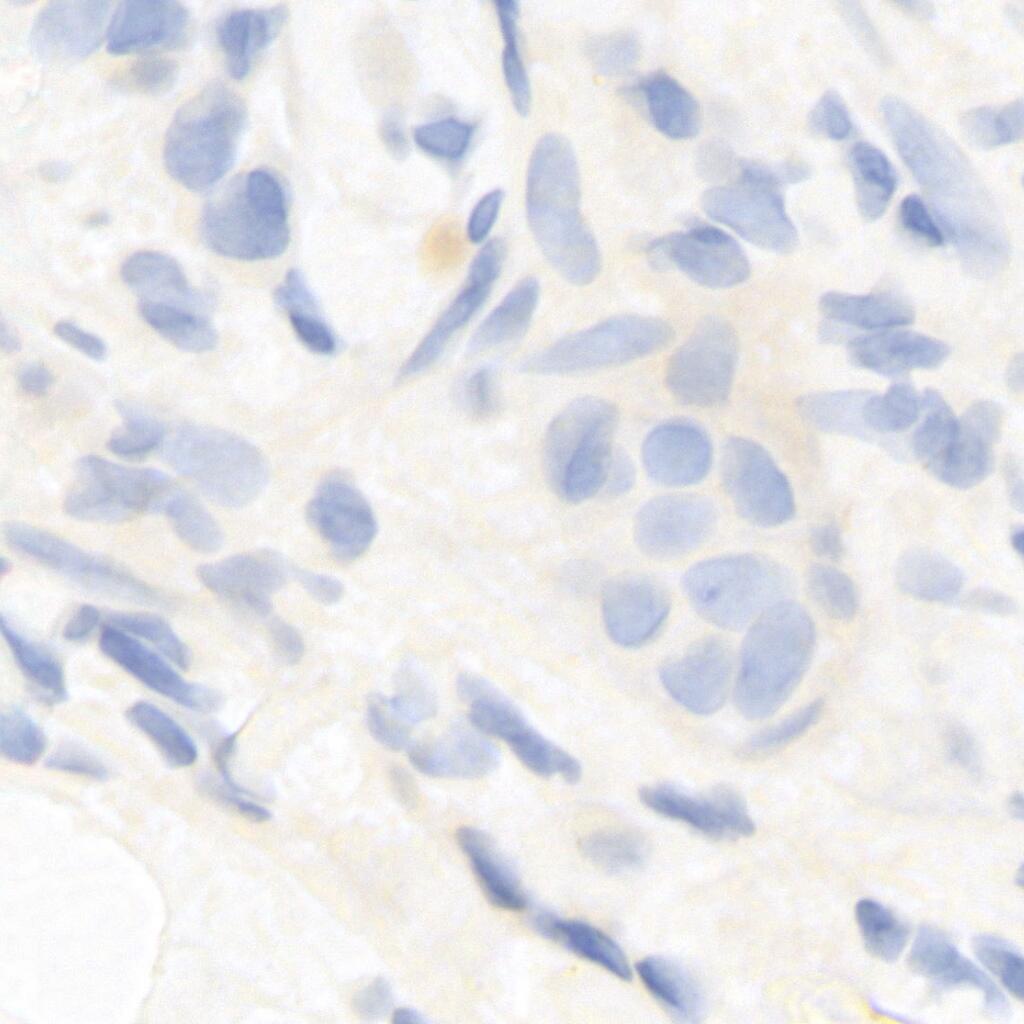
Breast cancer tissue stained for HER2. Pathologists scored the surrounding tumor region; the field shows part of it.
{"region_her2_ihc_score": "0", "interpretation": "negative"}